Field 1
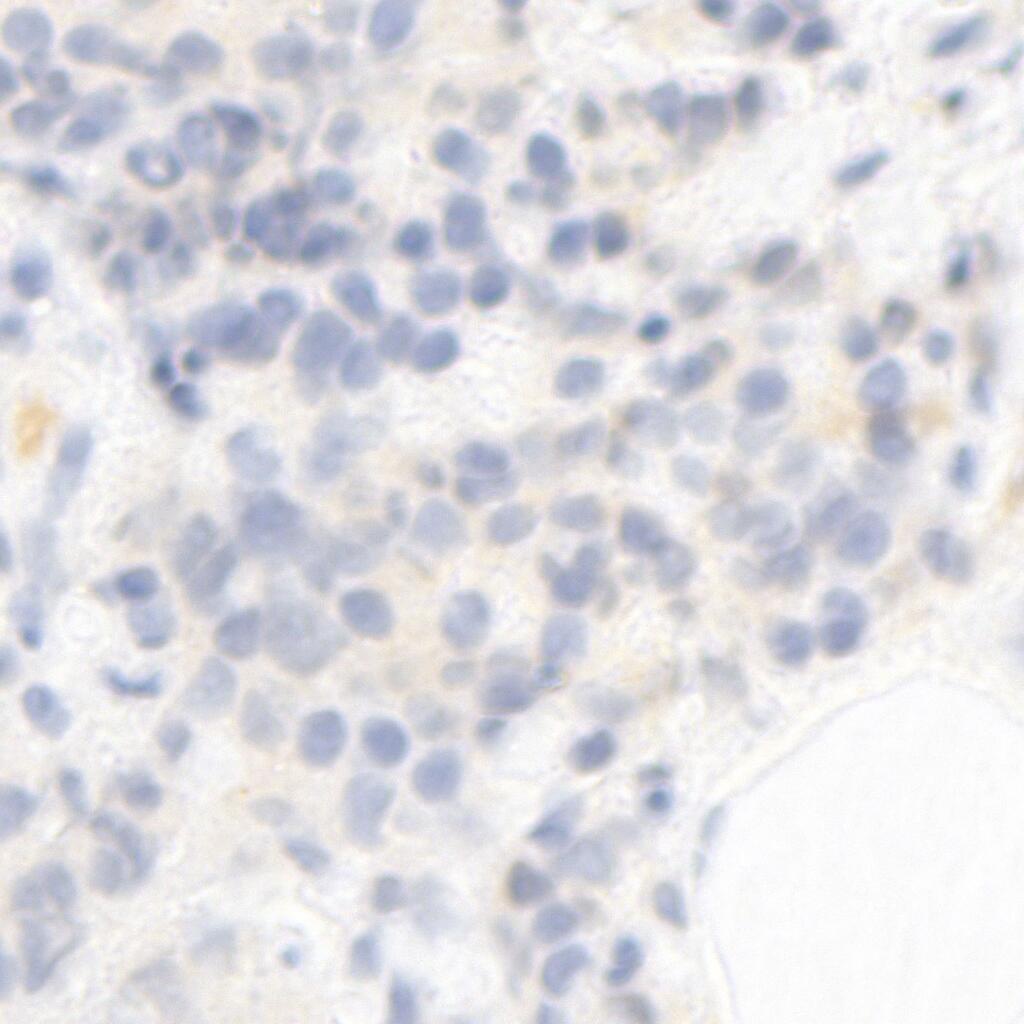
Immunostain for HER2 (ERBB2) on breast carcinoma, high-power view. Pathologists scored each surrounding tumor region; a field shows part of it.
HER2 score of the region: 0, negative.
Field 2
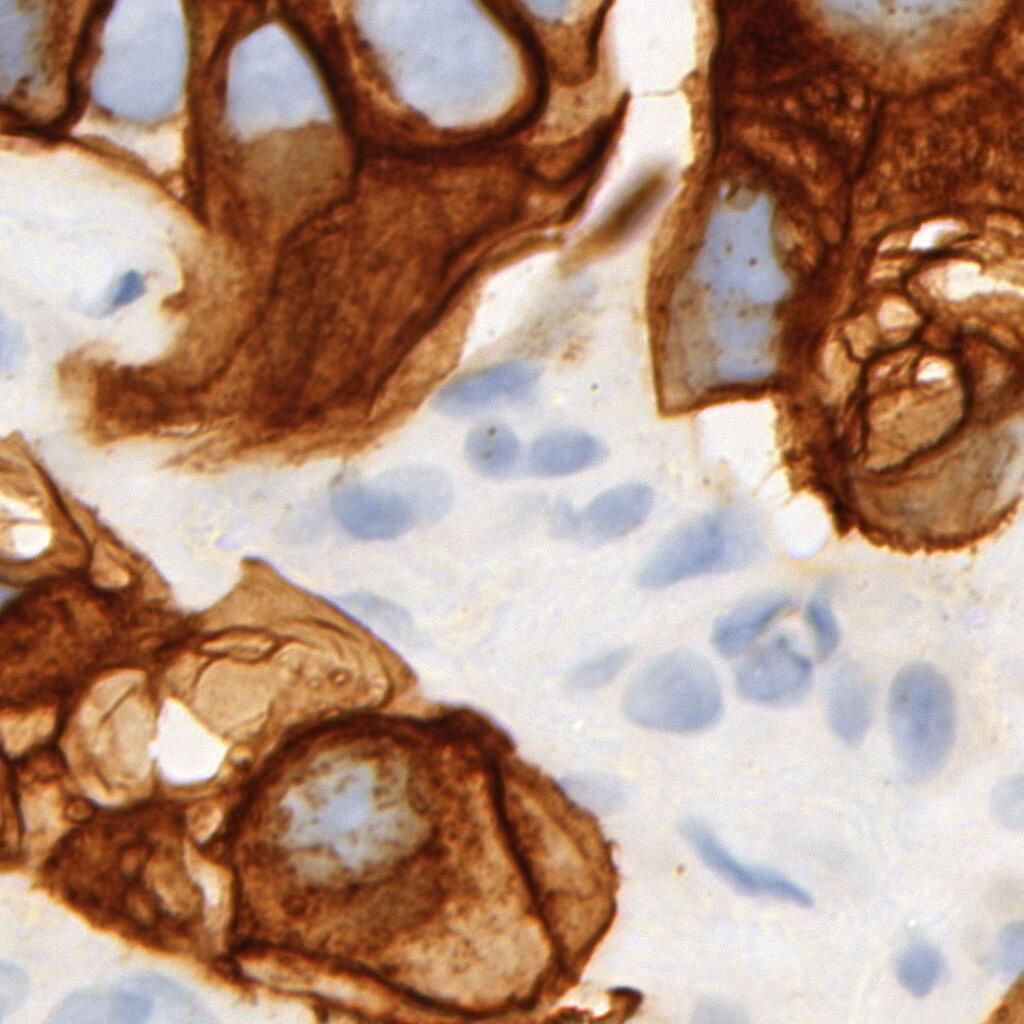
IHC score of the tumor region: 3+, positive. This score means strong, complete circumferential membrane staining in more than 10% of tumor cells.
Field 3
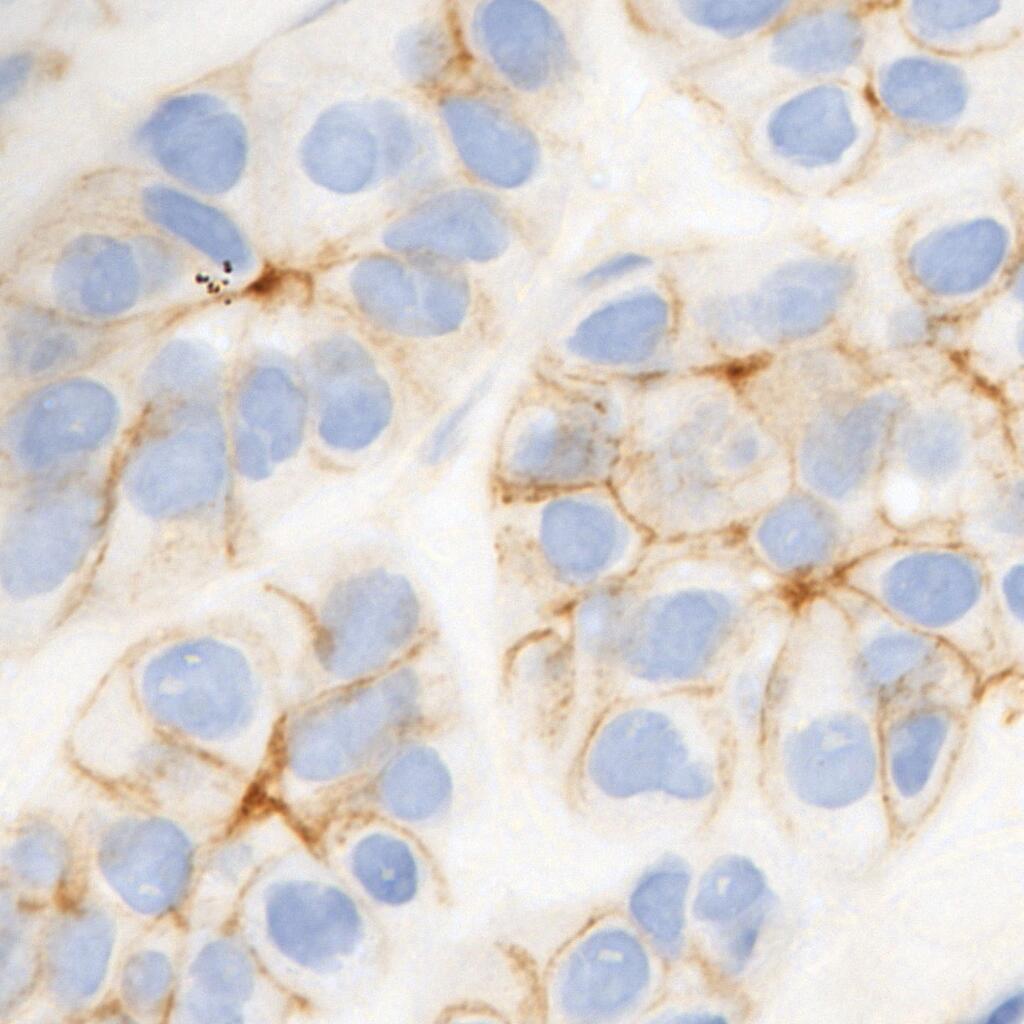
The region is negative for HER2 by immunohistochemistry (score 1+).
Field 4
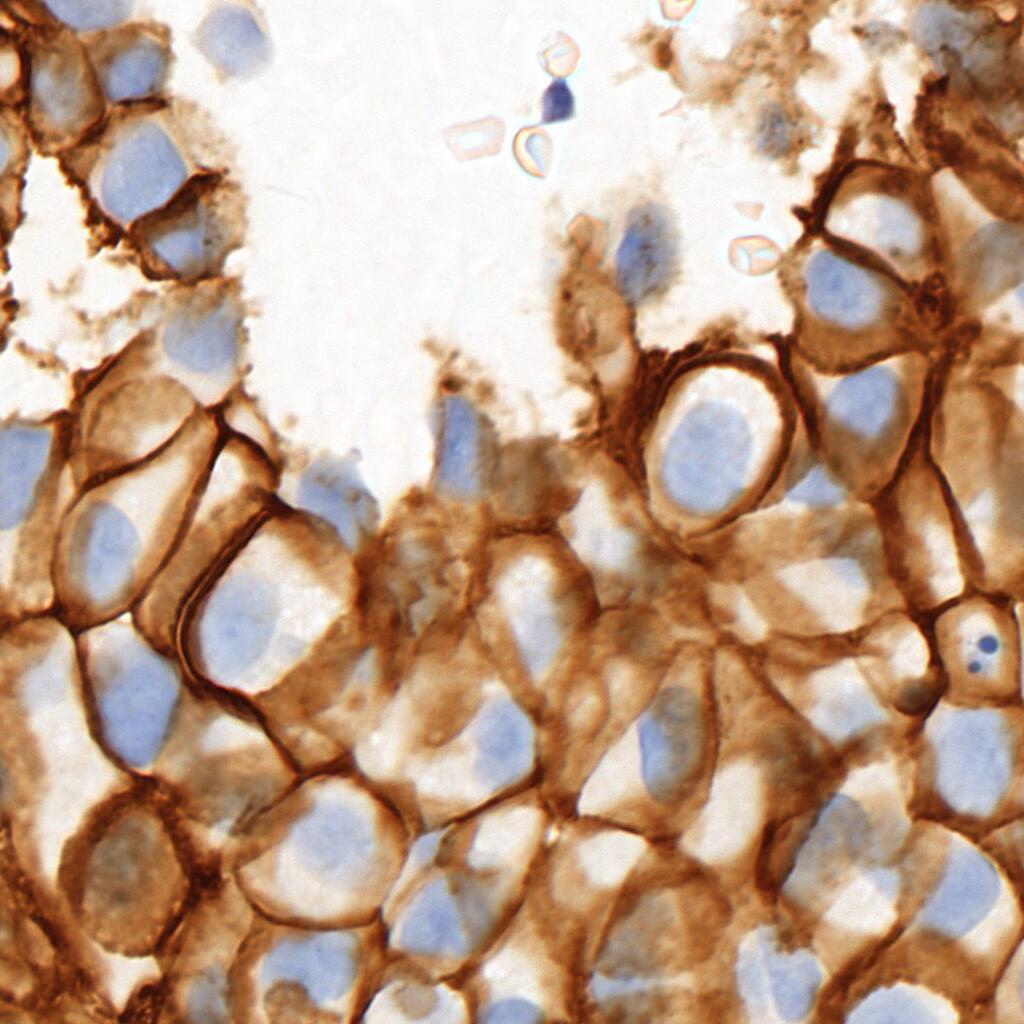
HER2 score of the region: 3+, positive. This score means intense, complete circumferential membrane staining in over 10% of tumor cells.